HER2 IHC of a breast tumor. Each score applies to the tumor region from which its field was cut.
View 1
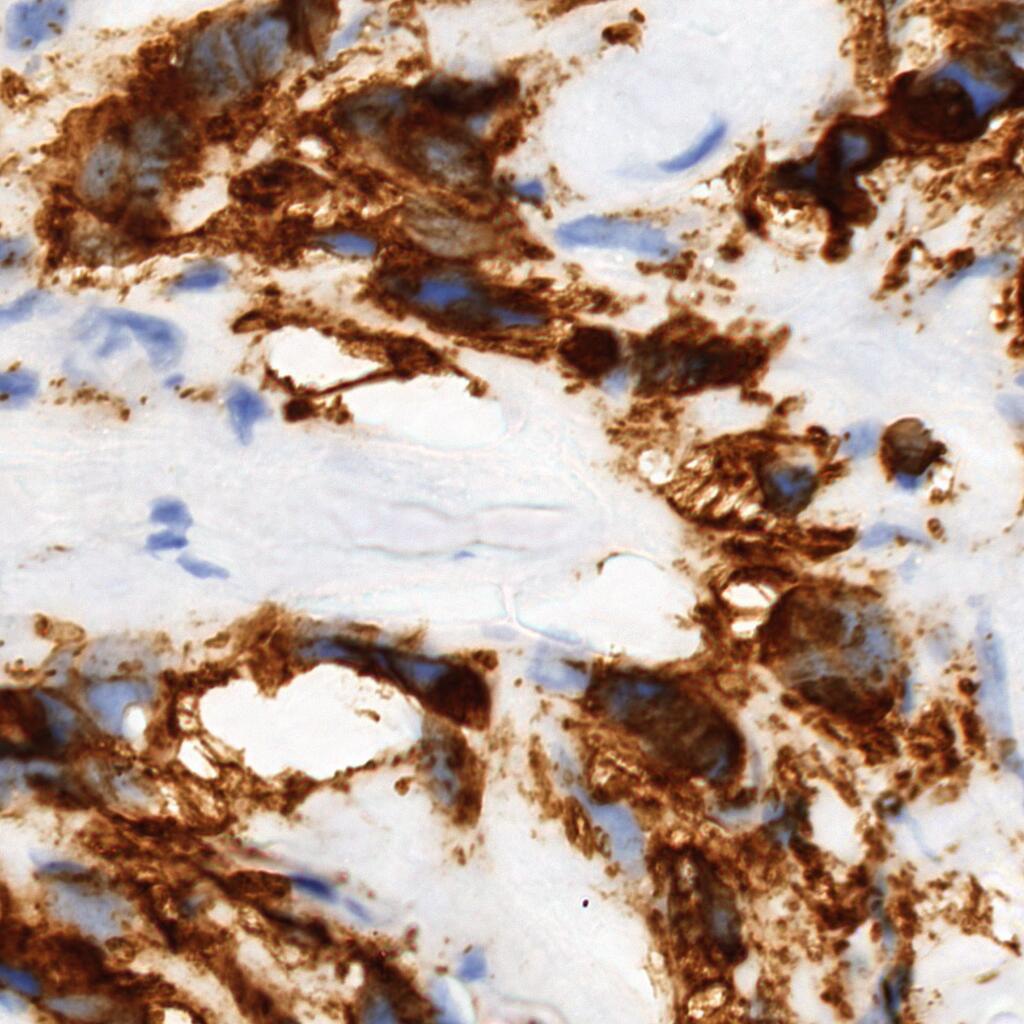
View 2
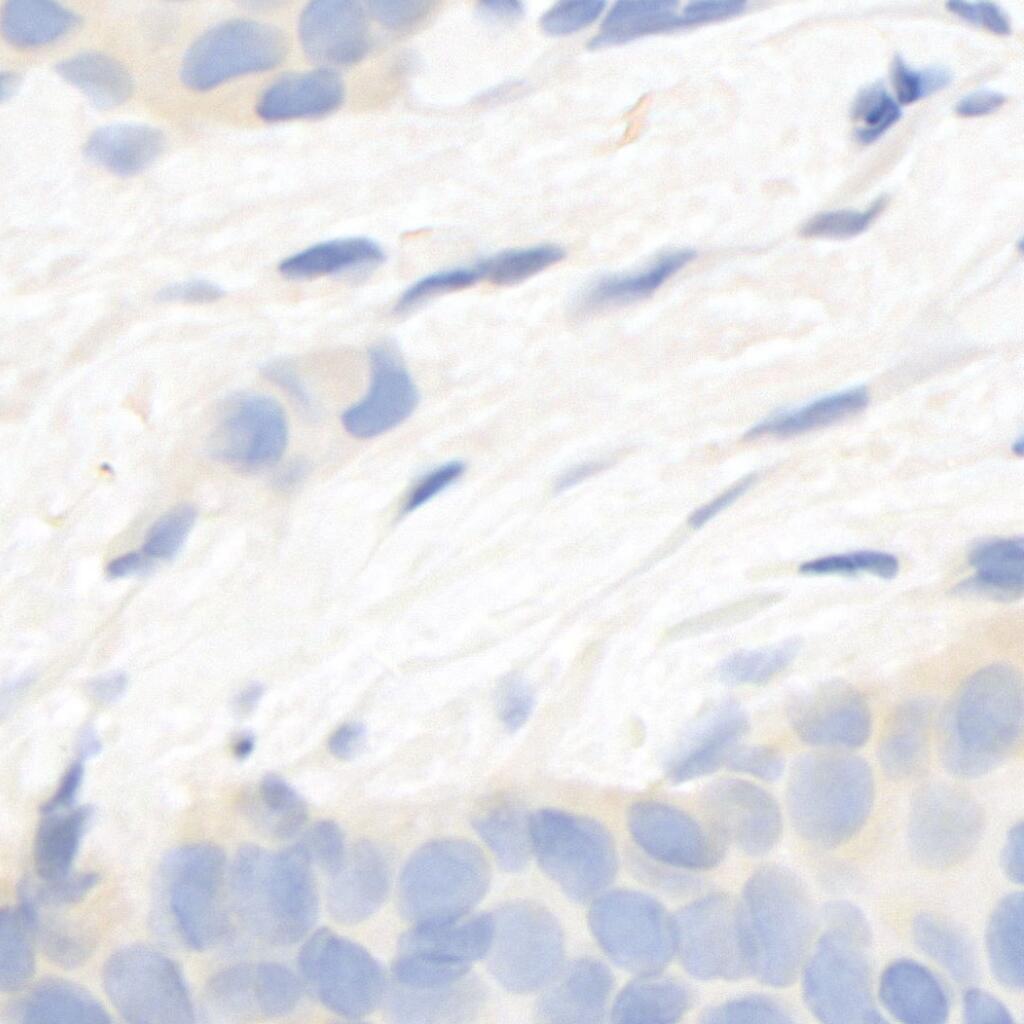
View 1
IHC score of the tumor region: 3+
Interpretation: positive
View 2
HER2 score of the region: 0
Interpretation: negative